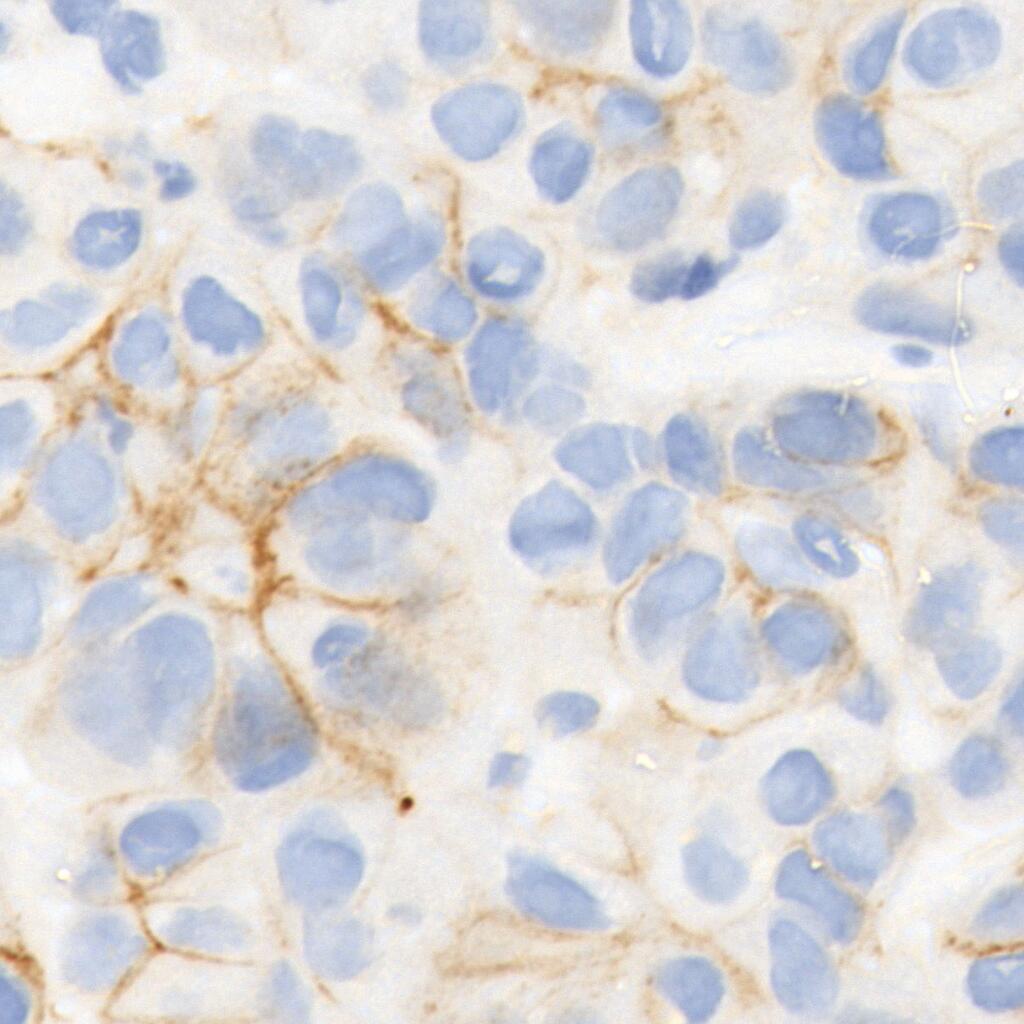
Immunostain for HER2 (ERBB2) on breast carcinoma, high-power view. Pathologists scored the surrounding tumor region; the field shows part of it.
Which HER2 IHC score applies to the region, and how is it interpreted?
HER2 score of the region: 1+ (negative).